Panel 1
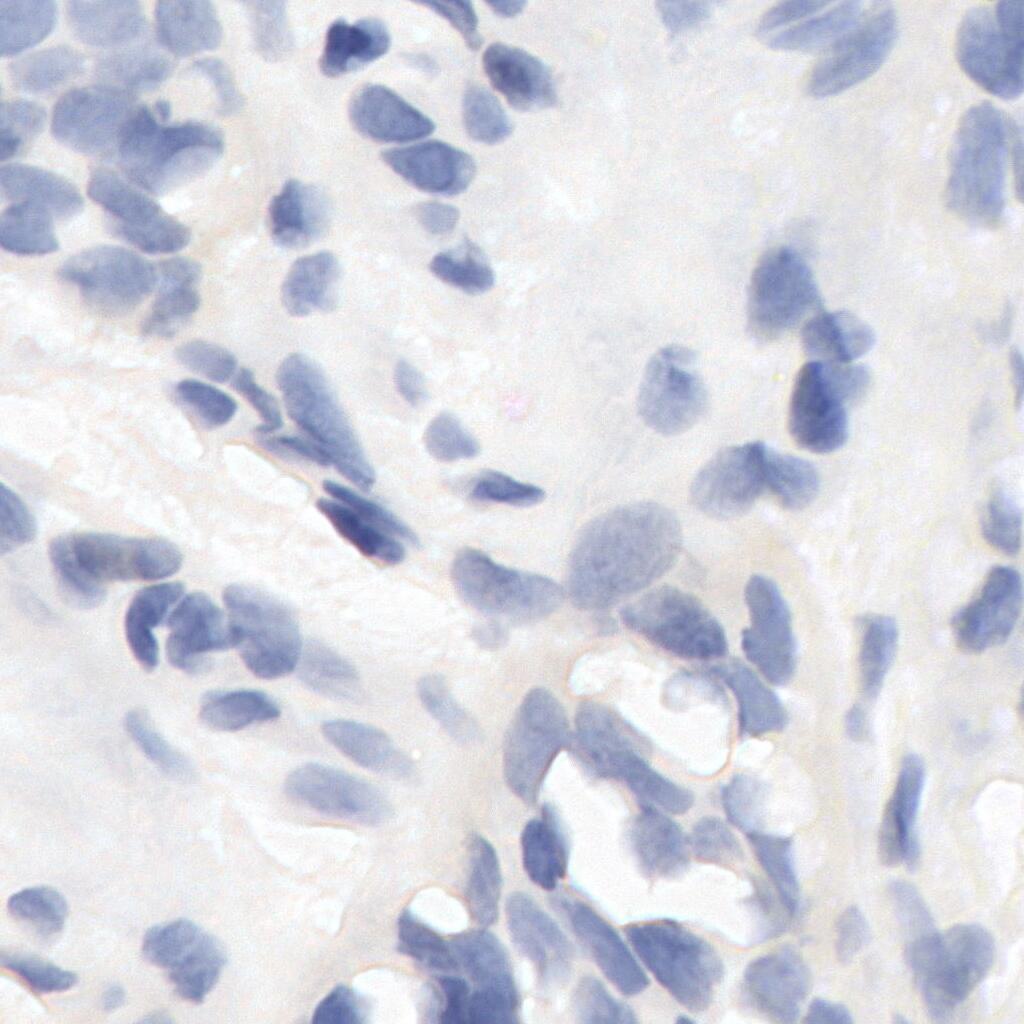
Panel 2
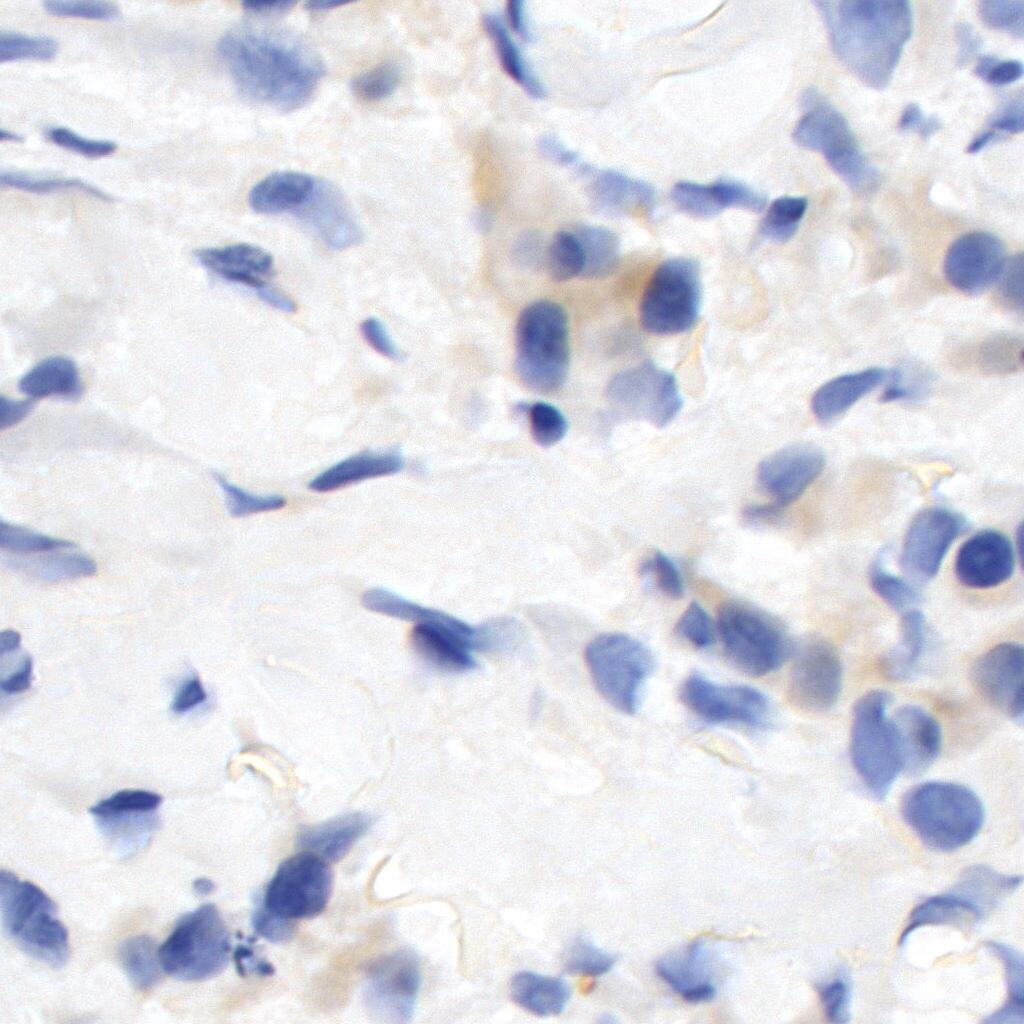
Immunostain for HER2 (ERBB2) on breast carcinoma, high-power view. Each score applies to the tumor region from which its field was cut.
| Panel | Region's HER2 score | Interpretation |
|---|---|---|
| 1 | 0 | negative |
| 2 | 0 | negative |